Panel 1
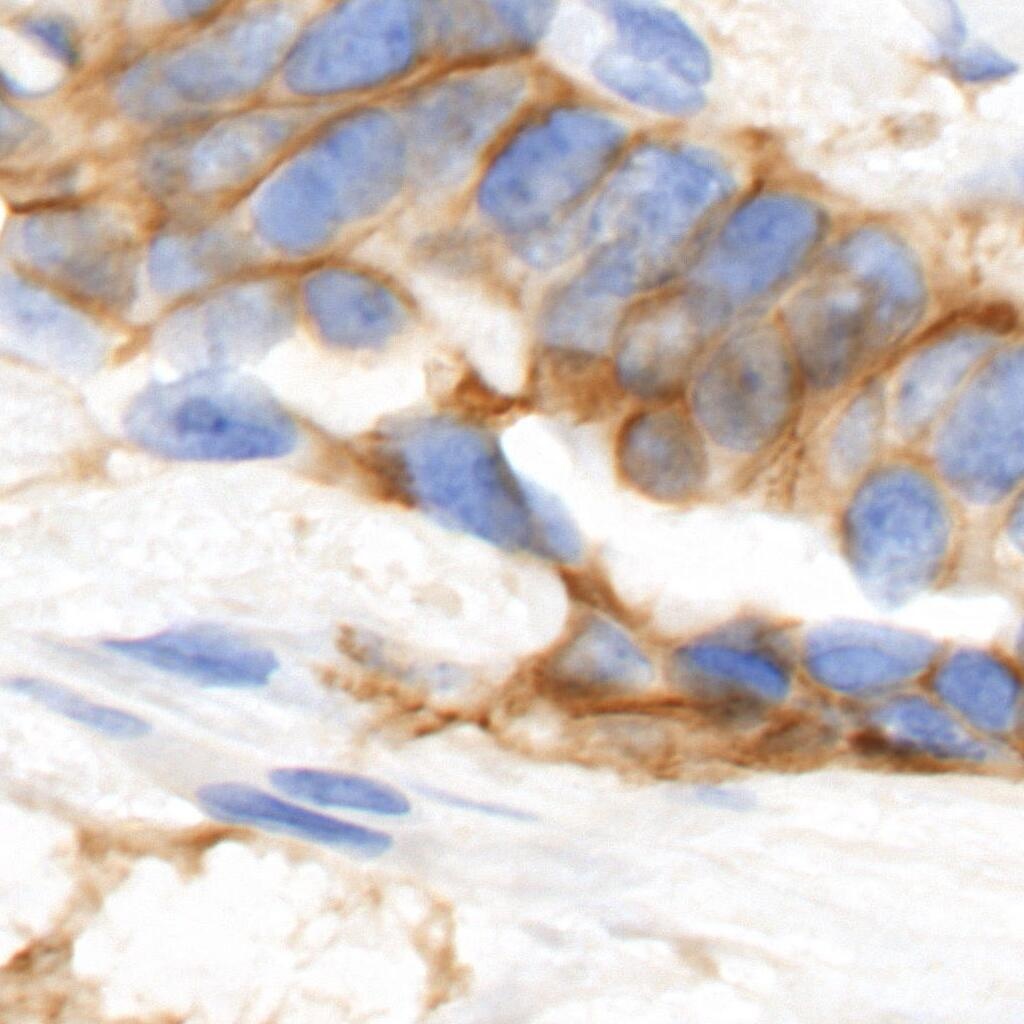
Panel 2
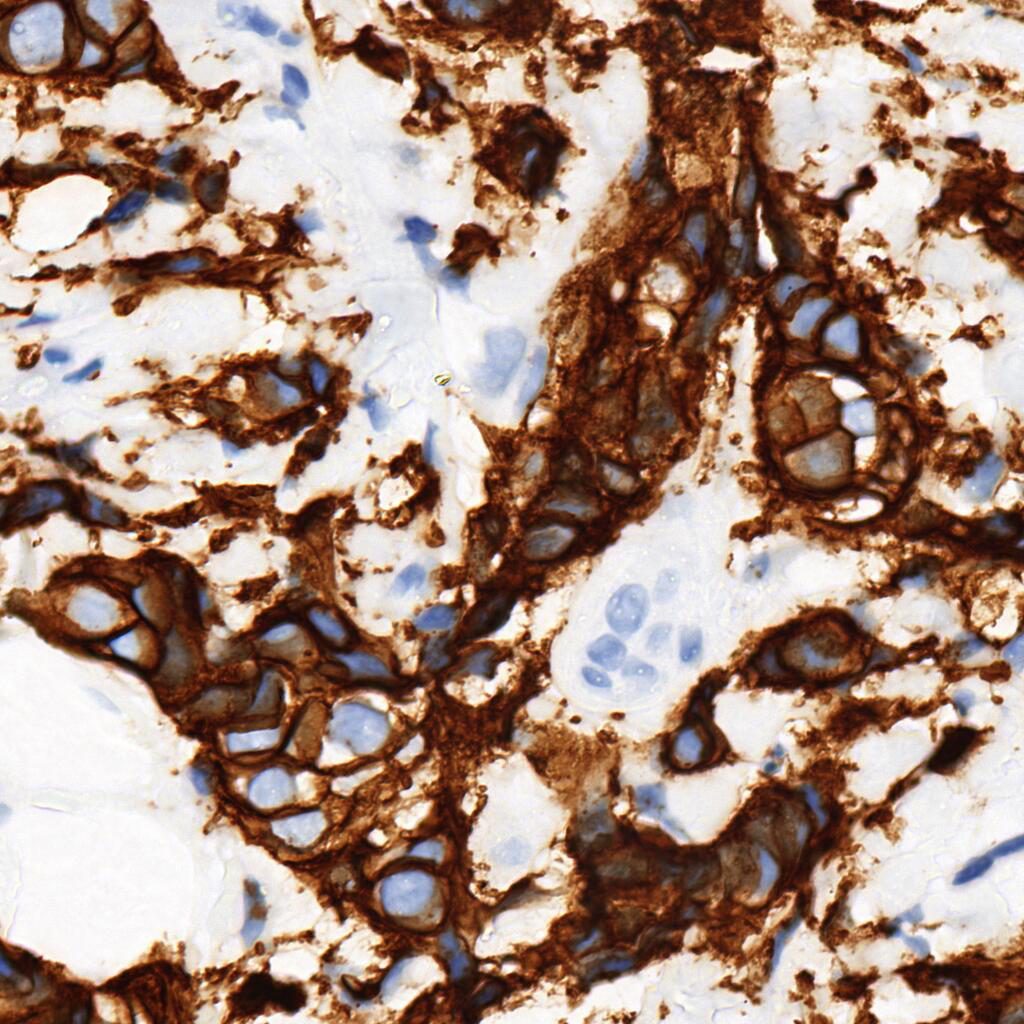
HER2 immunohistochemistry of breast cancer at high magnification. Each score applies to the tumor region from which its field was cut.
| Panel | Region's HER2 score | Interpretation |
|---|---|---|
| 1 | 2+ | equivocal |
| 2 | 3+ | positive |